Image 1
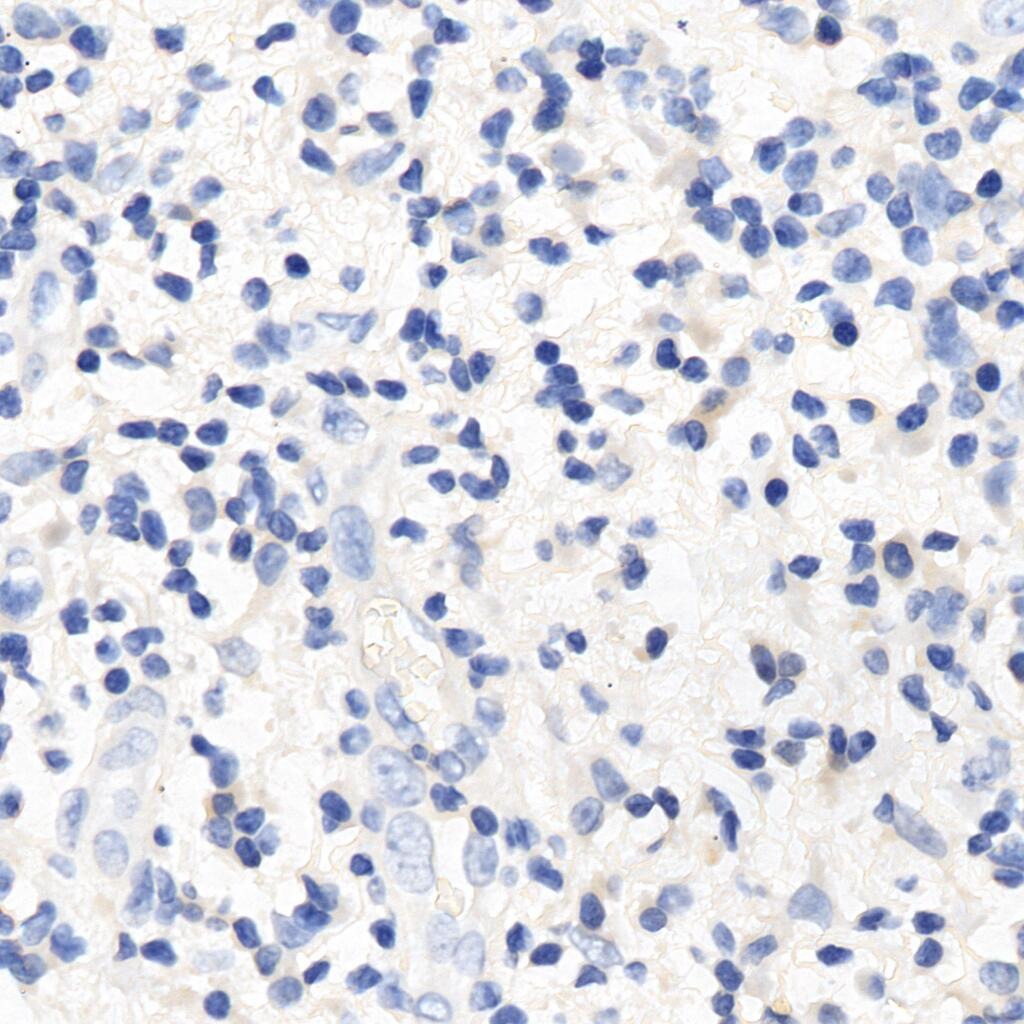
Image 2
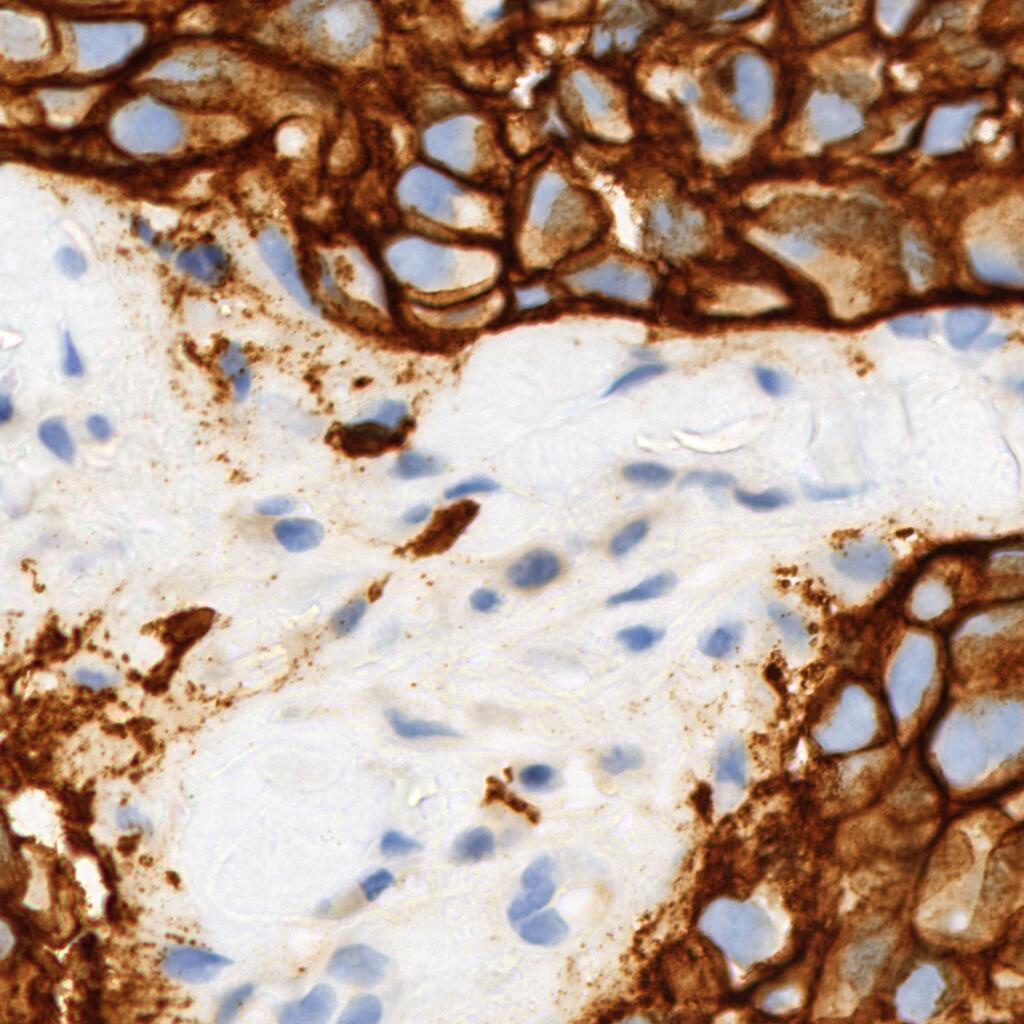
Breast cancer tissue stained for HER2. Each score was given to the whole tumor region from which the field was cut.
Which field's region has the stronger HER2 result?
The region of Image 2 (3+) scores higher than the region of Image 1 (0).
Image 1: negative.
Image 2: positive.